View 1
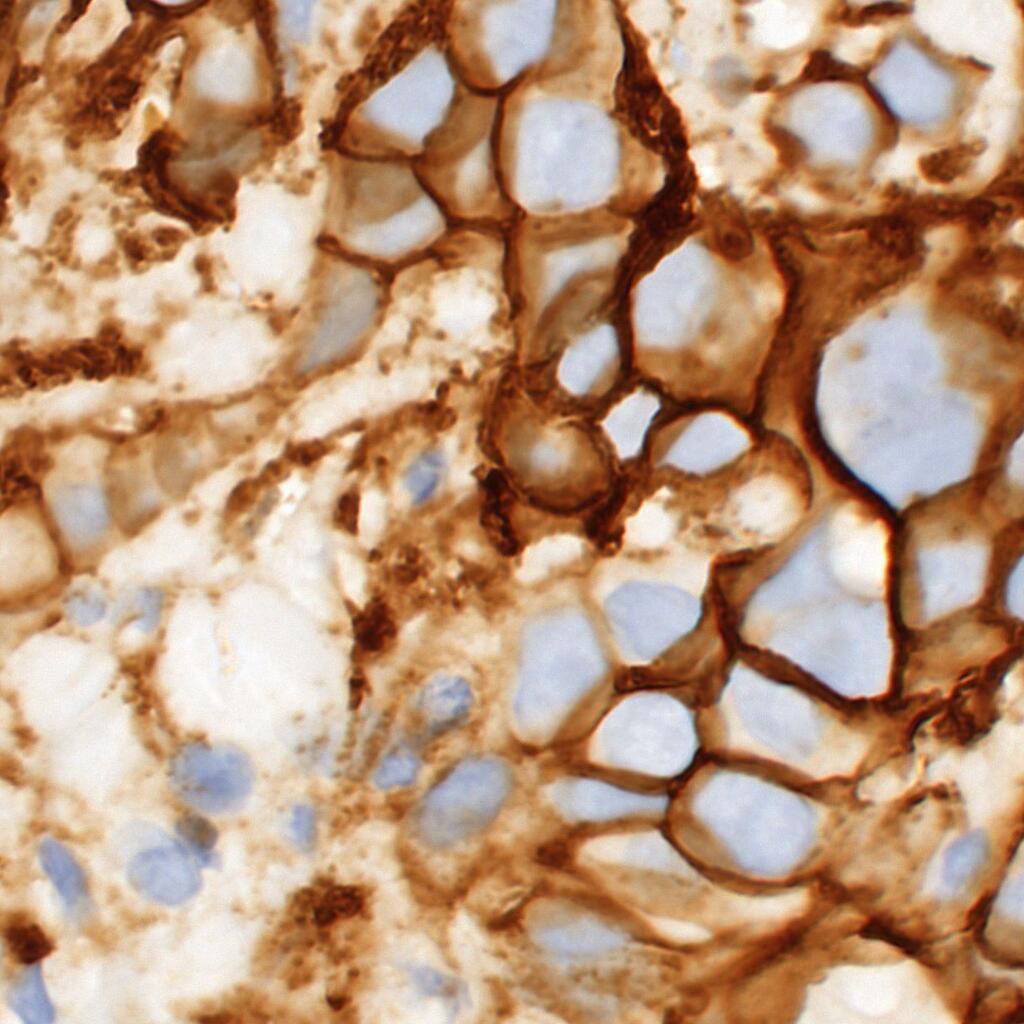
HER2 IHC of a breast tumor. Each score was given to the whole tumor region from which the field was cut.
IHC score of the tumor region: 3+, positive. This score means strong, complete circumferential membrane staining in more than 10% of tumor cells.
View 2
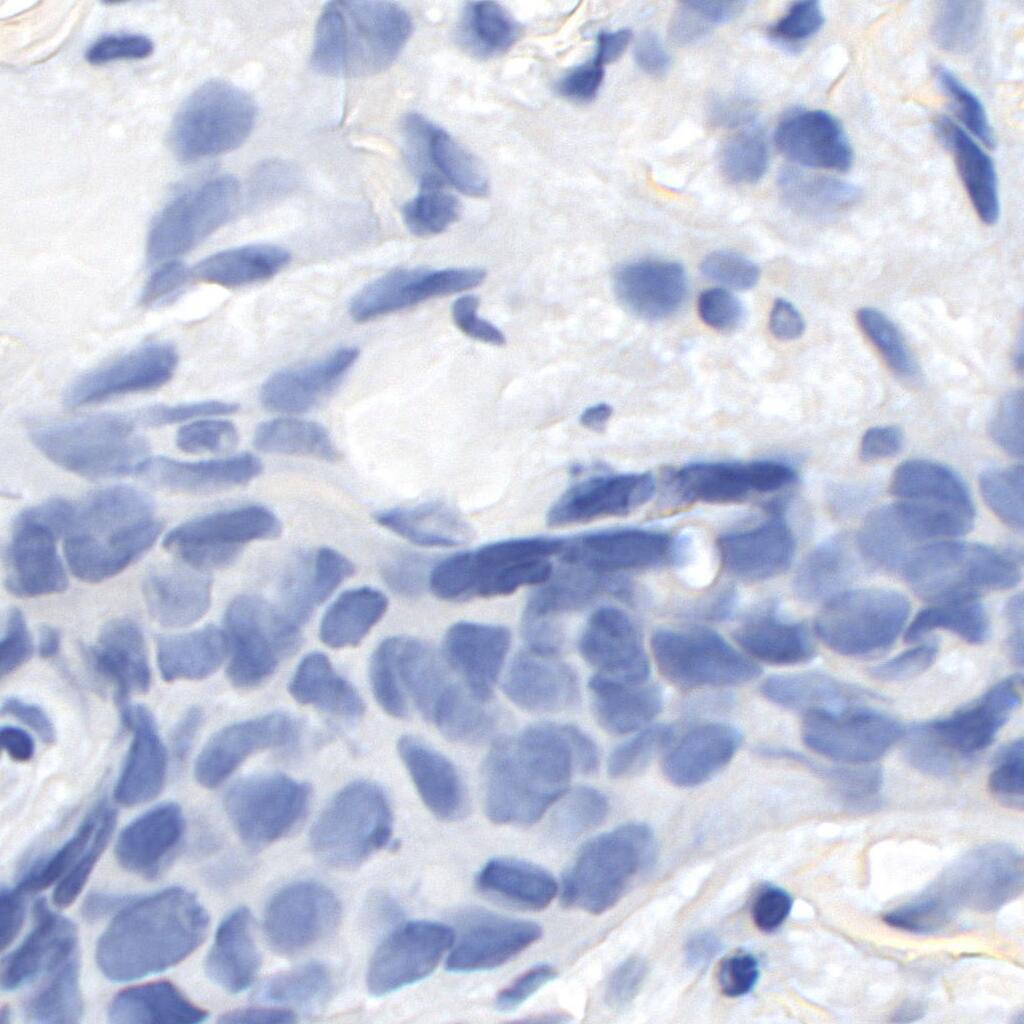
Region's HER2 IHC score: 0, negative.
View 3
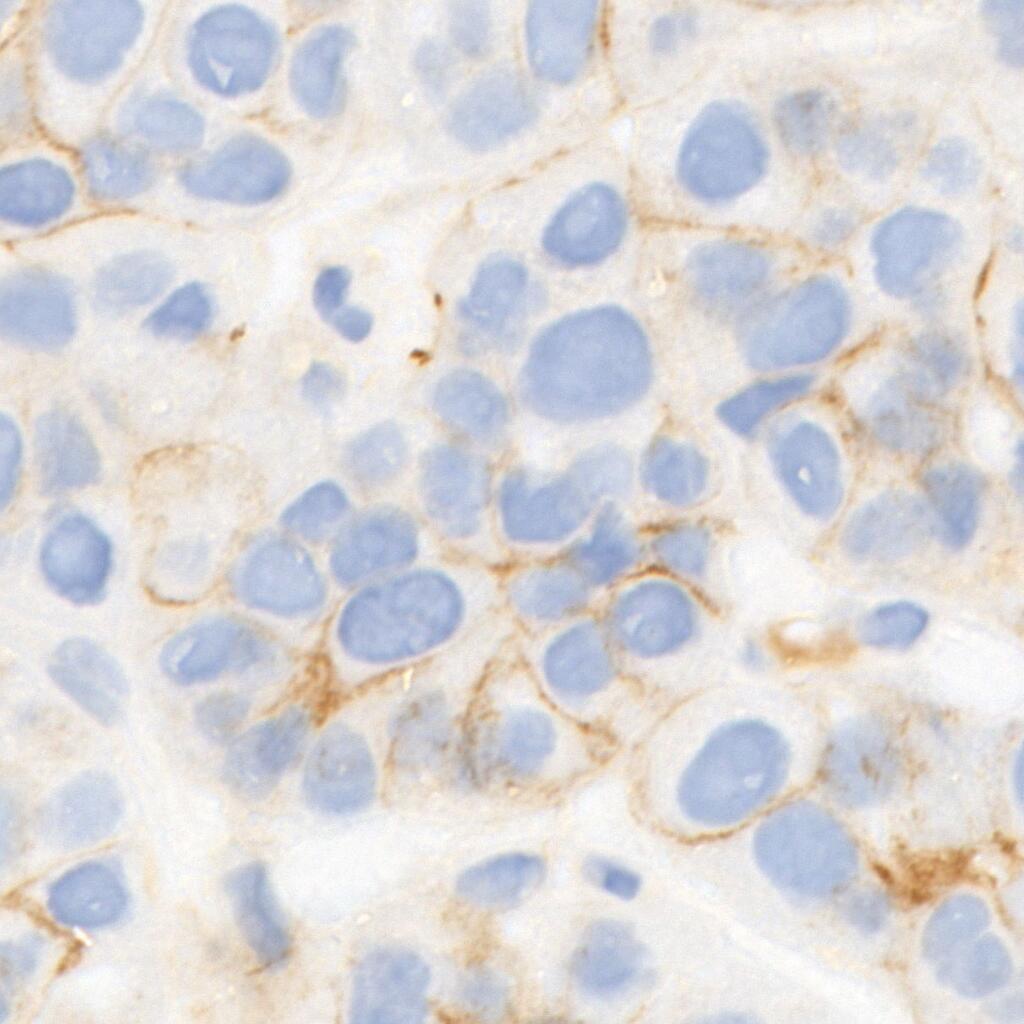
The region scores 1+, which is negative.
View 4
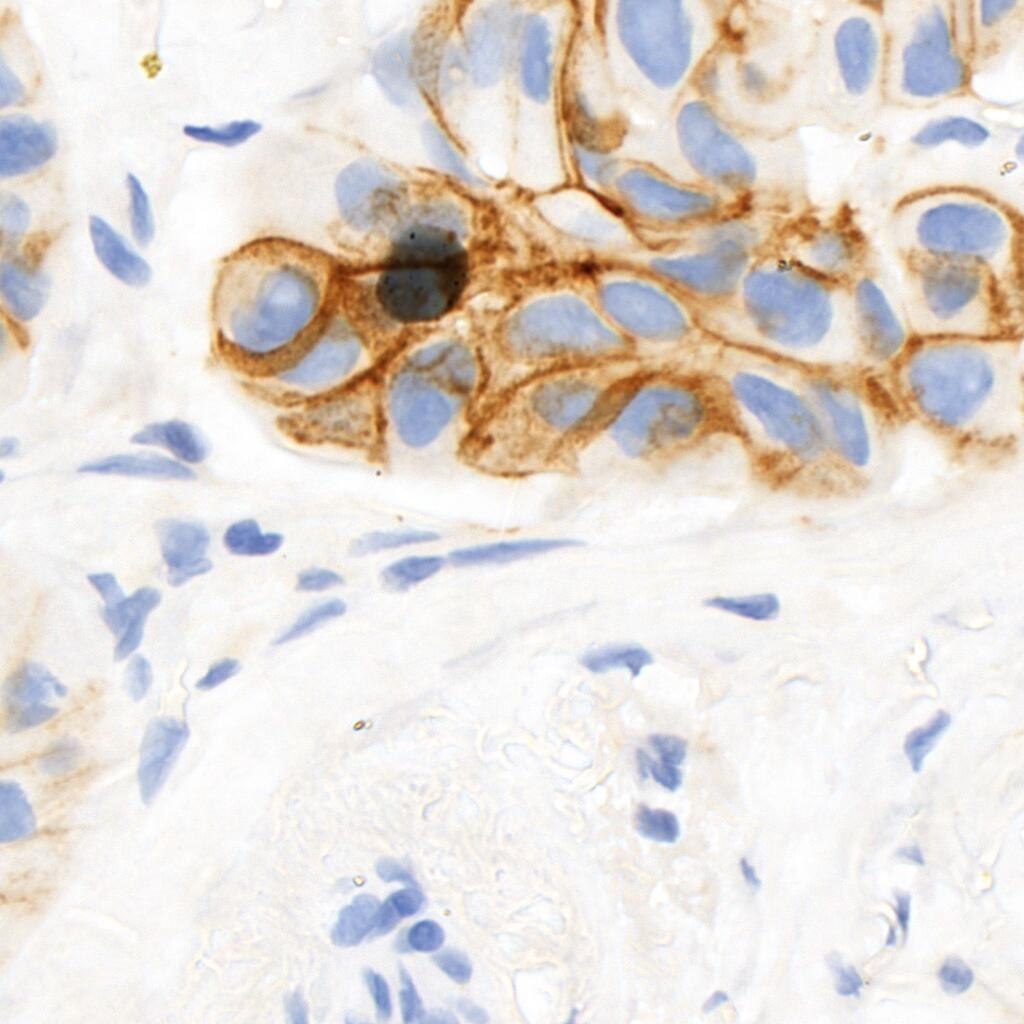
The region scores 2+, a score defined as weak to moderate circumferential membrane staining in over 10% of tumor cells. The result is equivocal.